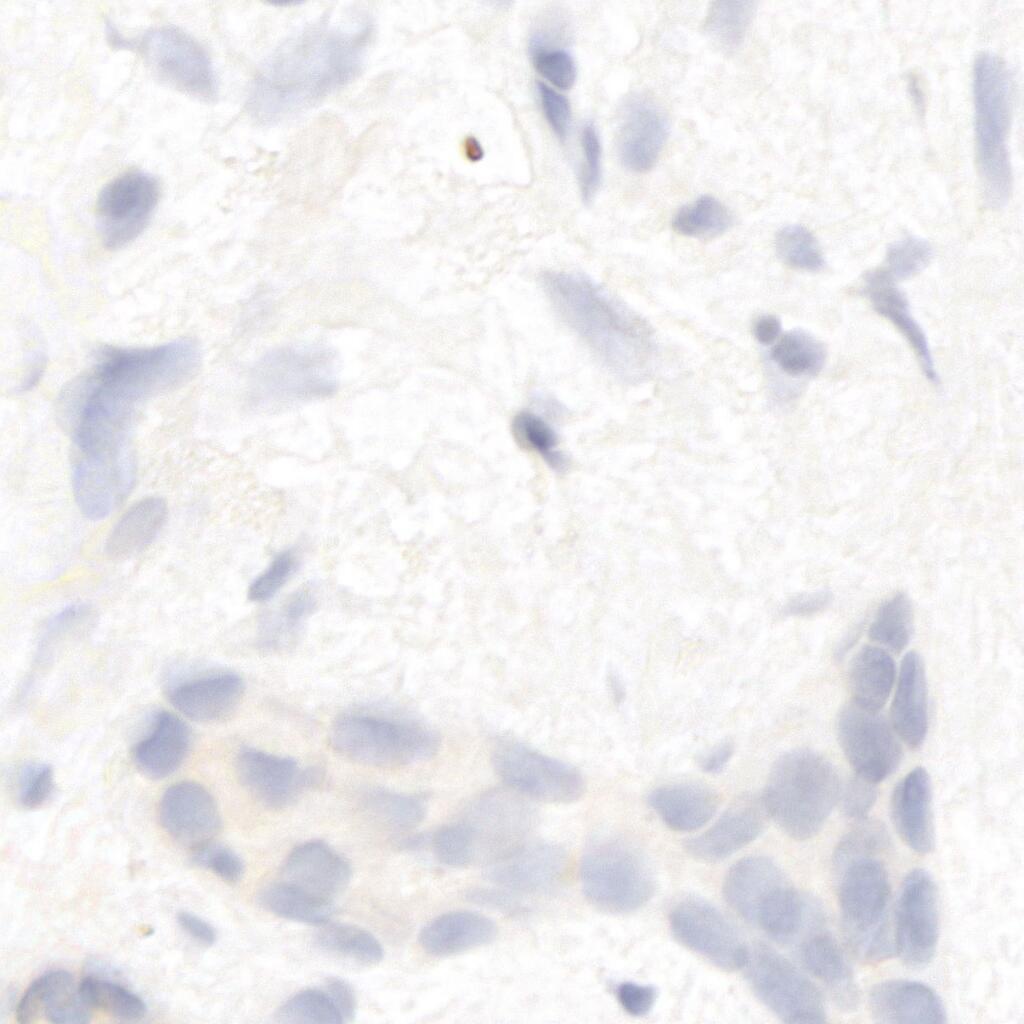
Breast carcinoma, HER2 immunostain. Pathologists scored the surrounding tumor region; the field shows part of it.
{"region_her2_ihc_score": "0", "interpretation": "negative"}